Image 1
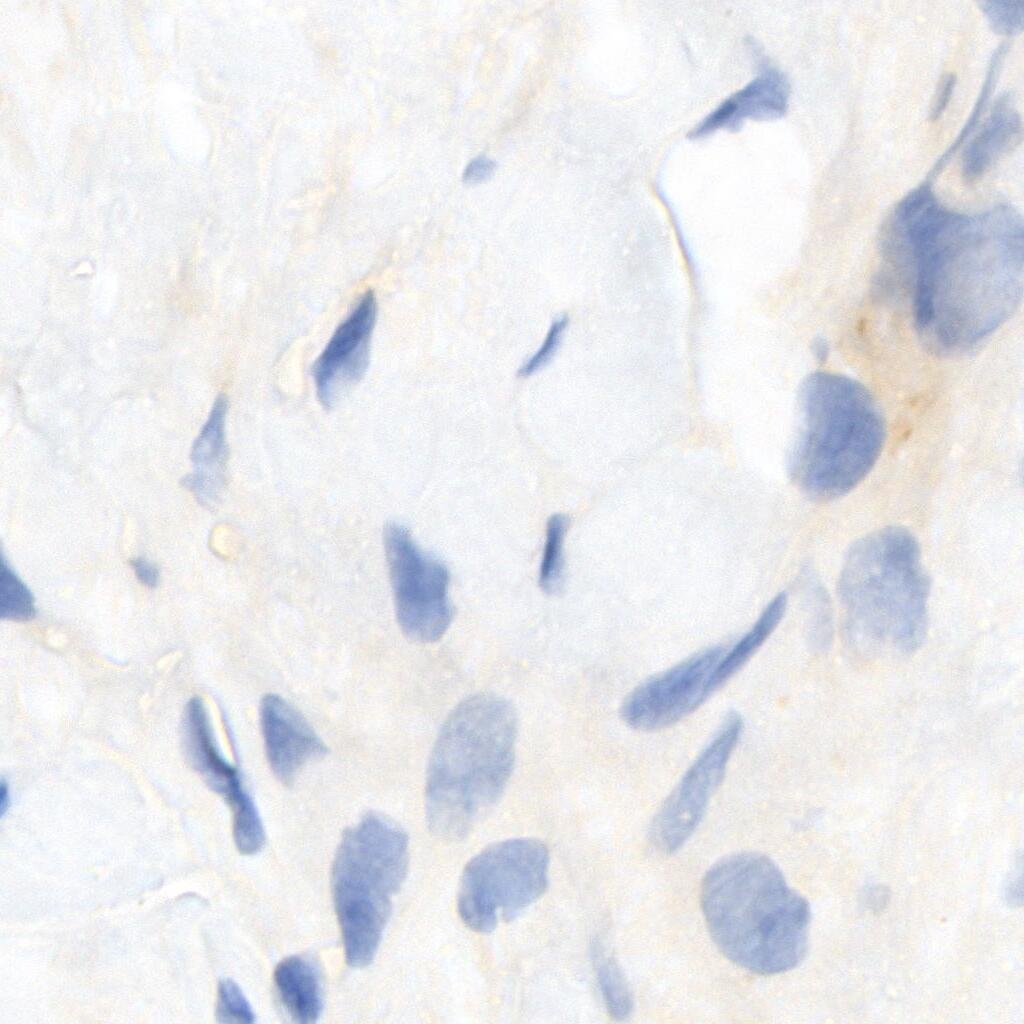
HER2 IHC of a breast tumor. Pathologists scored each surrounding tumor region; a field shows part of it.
The region is negative for HER2 by immunohistochemistry (score 0).
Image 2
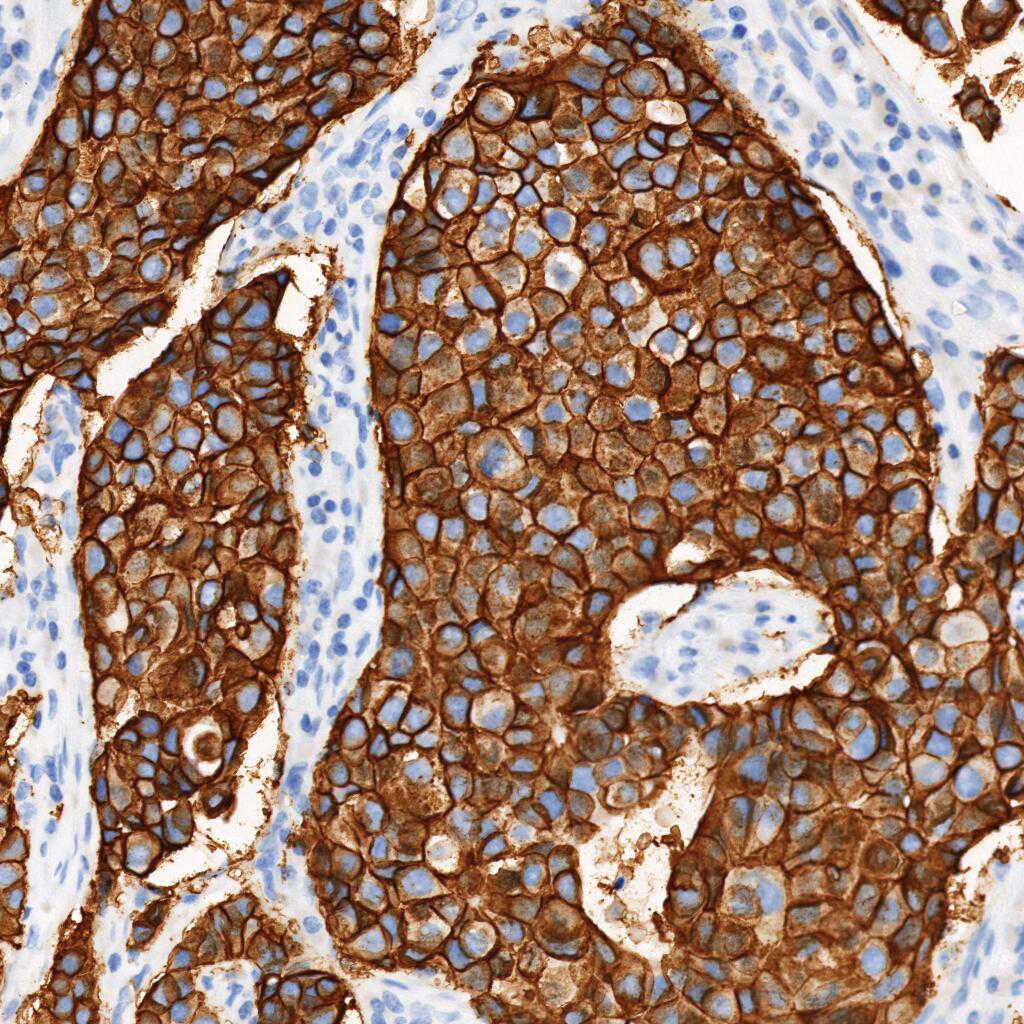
IHC score of the tumor region: 3+, positive.
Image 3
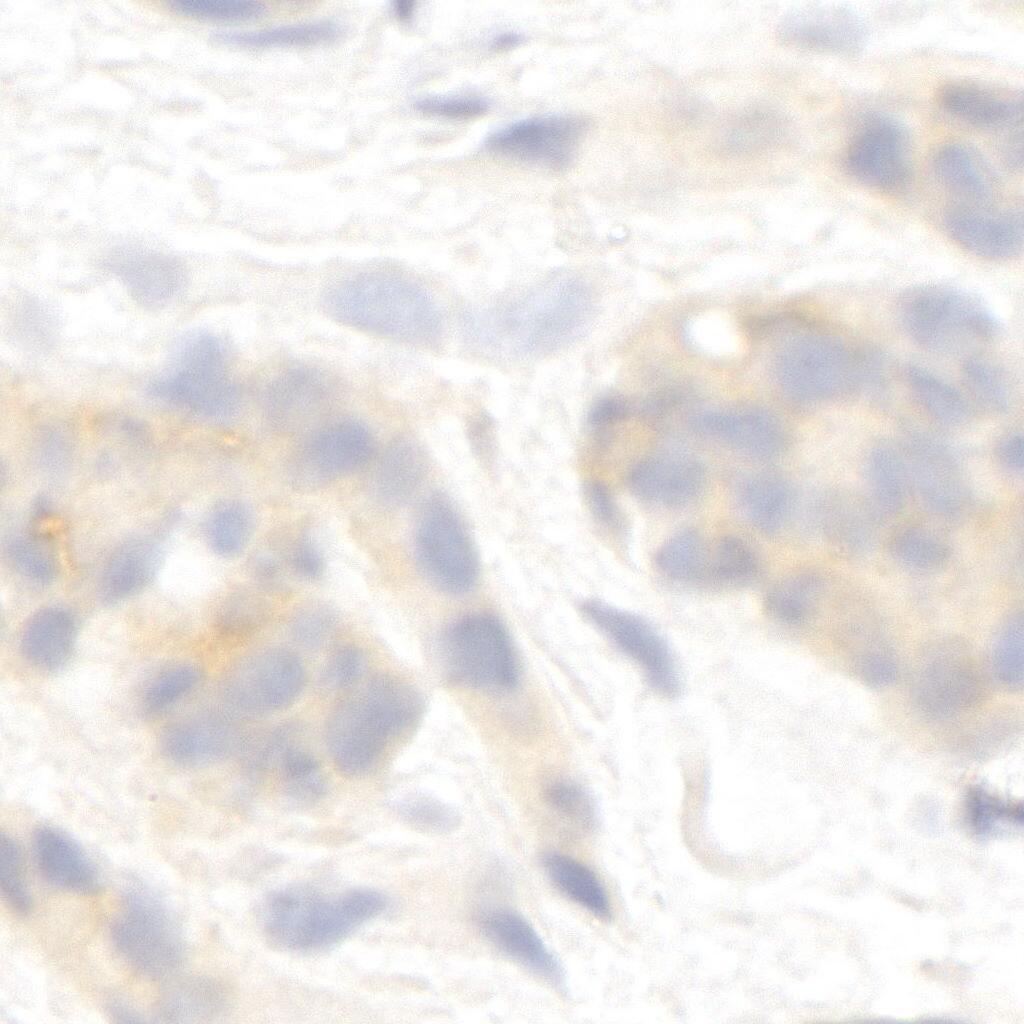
IHC score of the tumor region: 0, negative.
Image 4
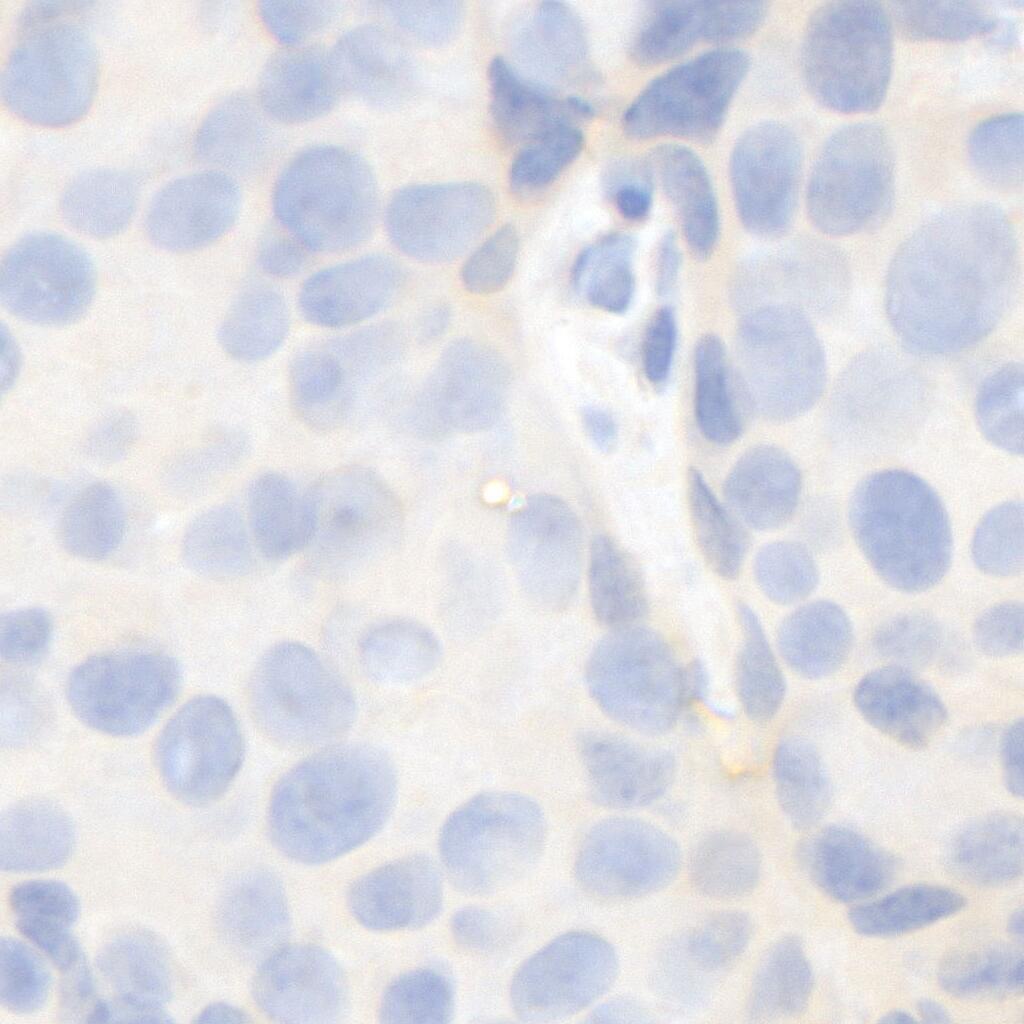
Region's HER2 IHC score: 0 (negative).